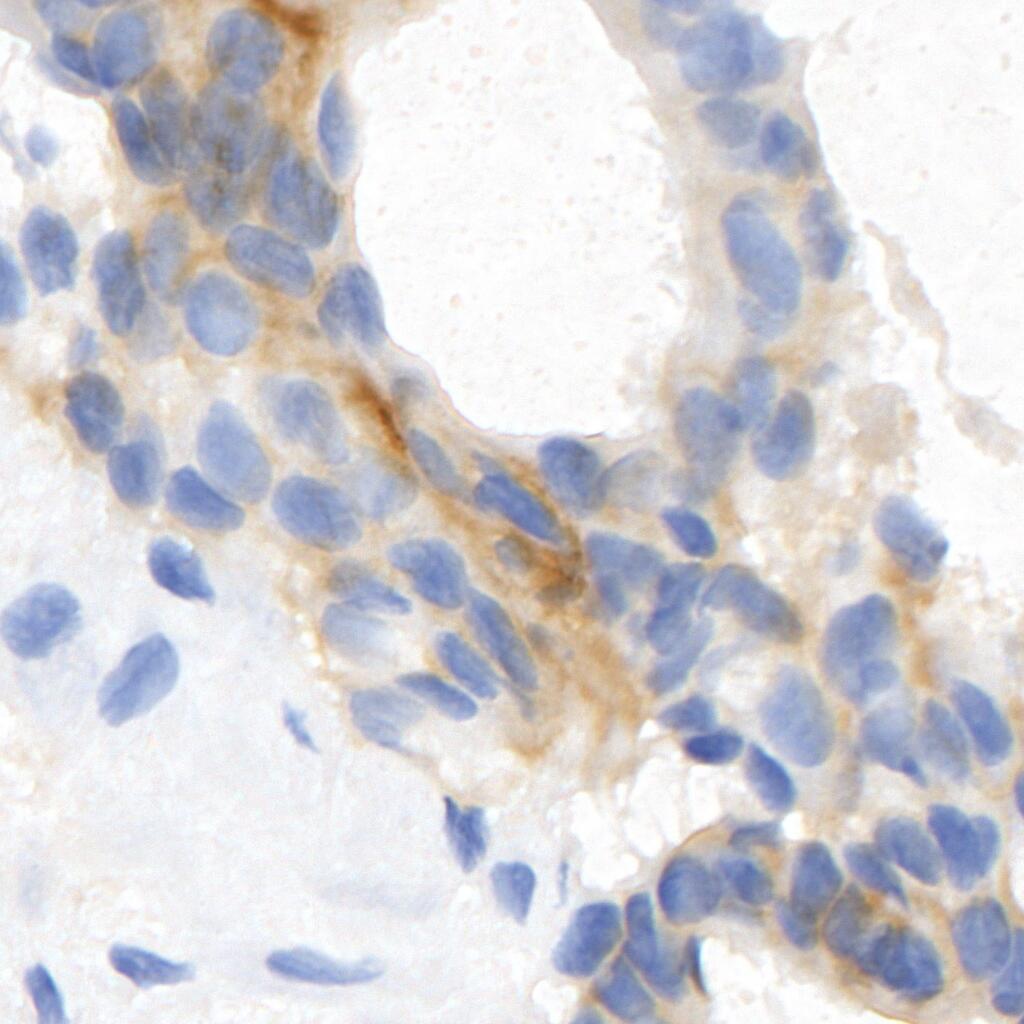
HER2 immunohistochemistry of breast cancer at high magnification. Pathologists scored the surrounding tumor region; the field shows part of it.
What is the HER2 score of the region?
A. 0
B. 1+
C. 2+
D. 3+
B. 1+